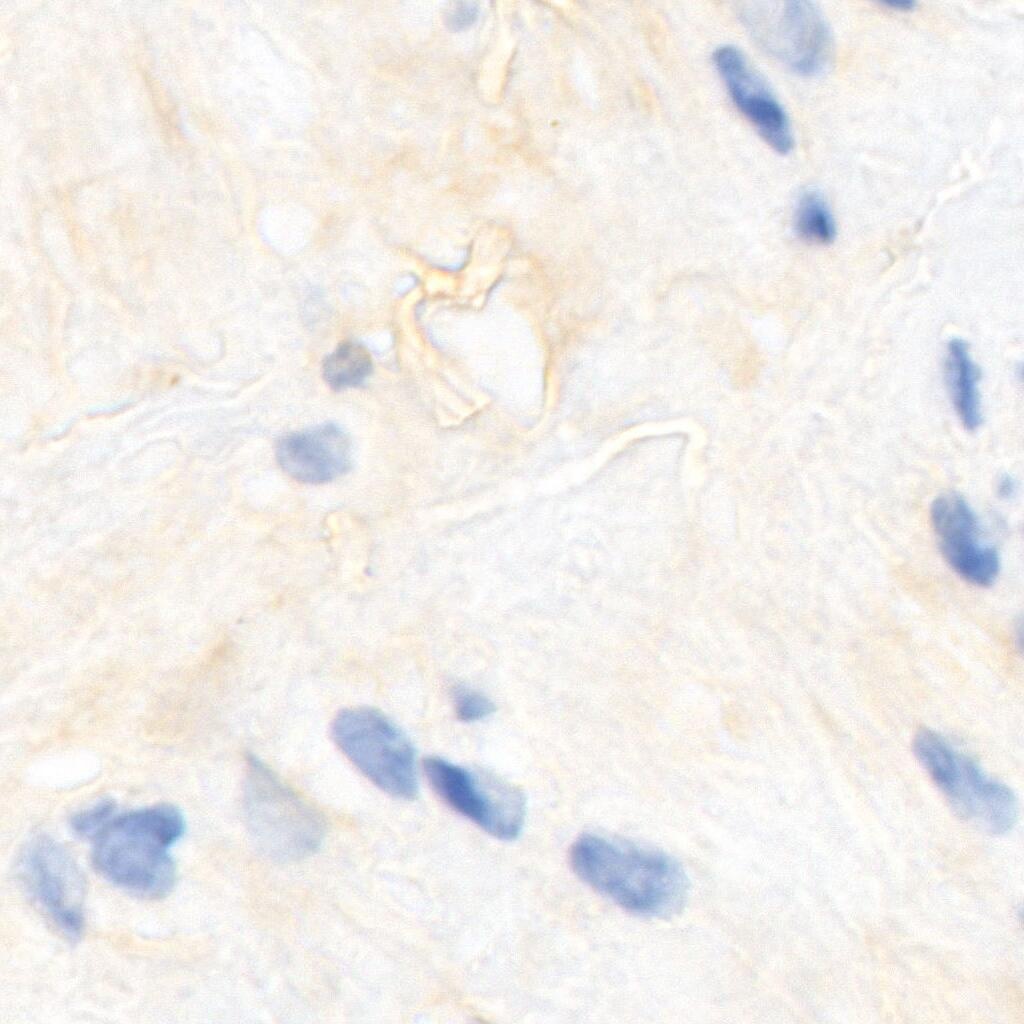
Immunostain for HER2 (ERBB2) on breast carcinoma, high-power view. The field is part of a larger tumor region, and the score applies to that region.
{"region_her2_score": "0", "interpretation": "negative"}